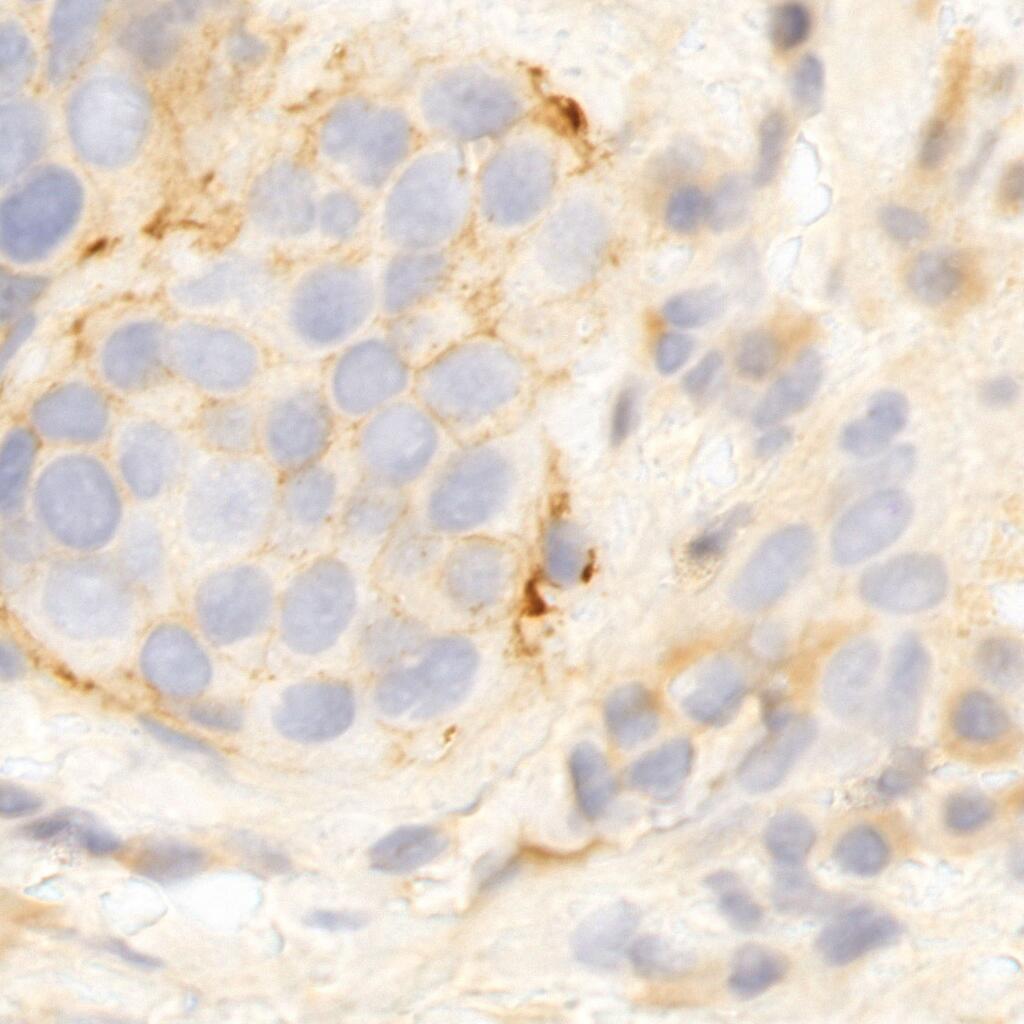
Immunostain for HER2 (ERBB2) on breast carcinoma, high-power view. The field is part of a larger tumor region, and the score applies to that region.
HER2 score of the region: 1+ (negative).